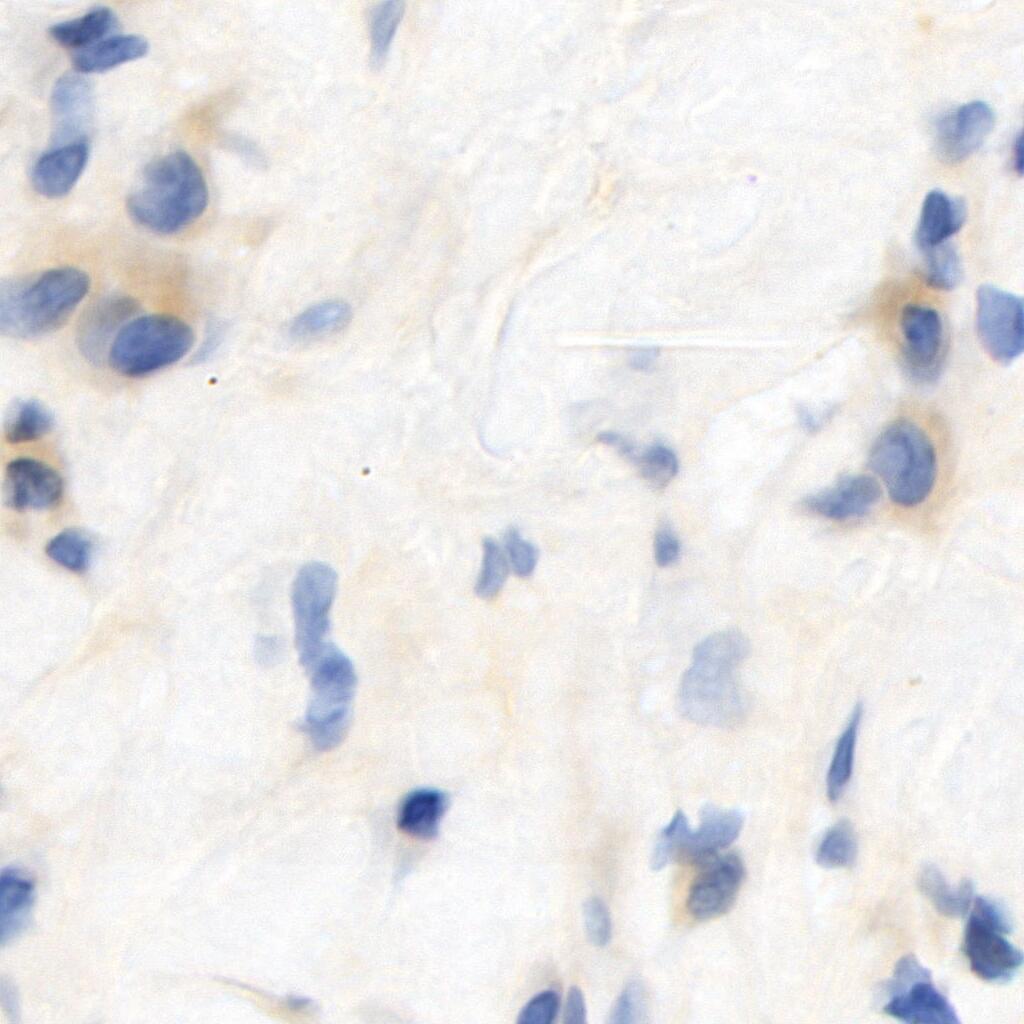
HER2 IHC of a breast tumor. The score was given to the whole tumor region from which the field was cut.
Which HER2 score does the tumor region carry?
The region is negative for HER2 by immunohistochemistry (score 0).